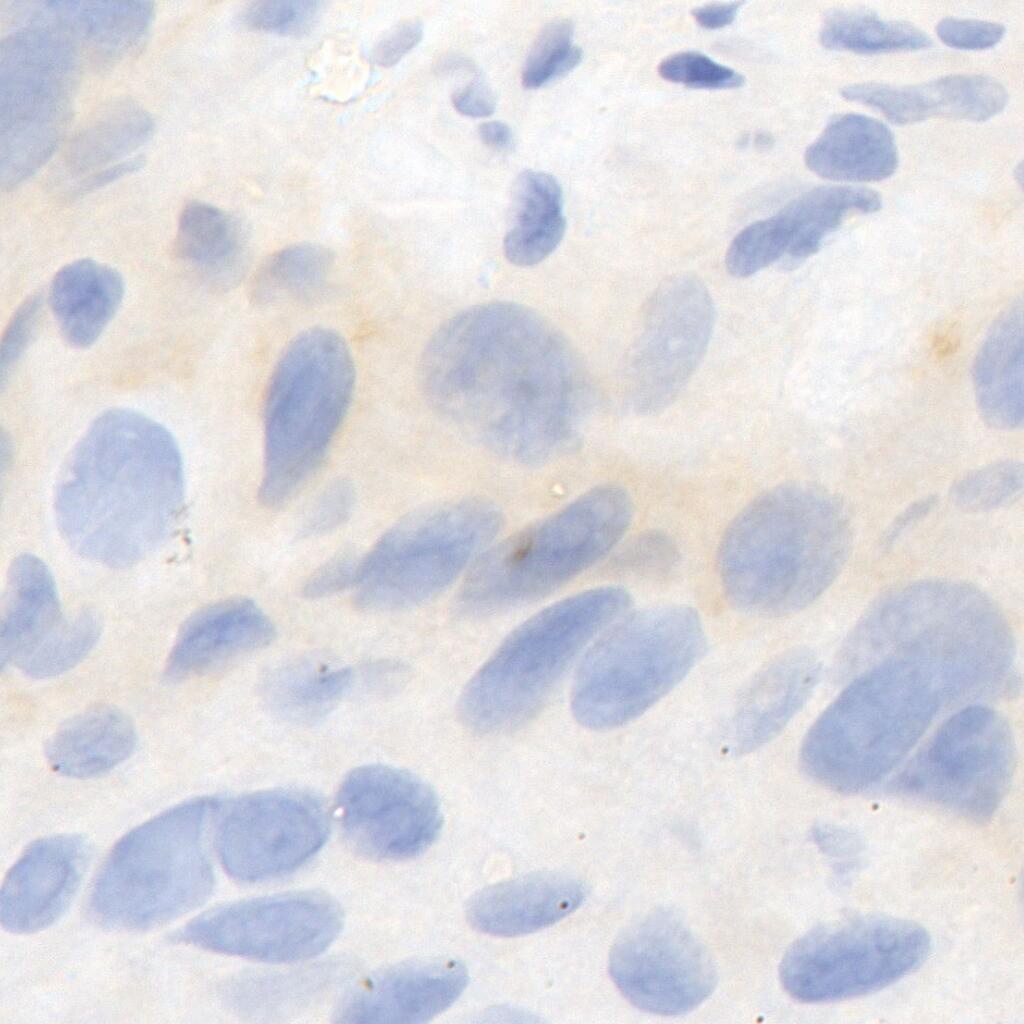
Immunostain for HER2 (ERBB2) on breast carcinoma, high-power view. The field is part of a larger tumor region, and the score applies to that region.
Region's HER2 IHC score: 0, negative.